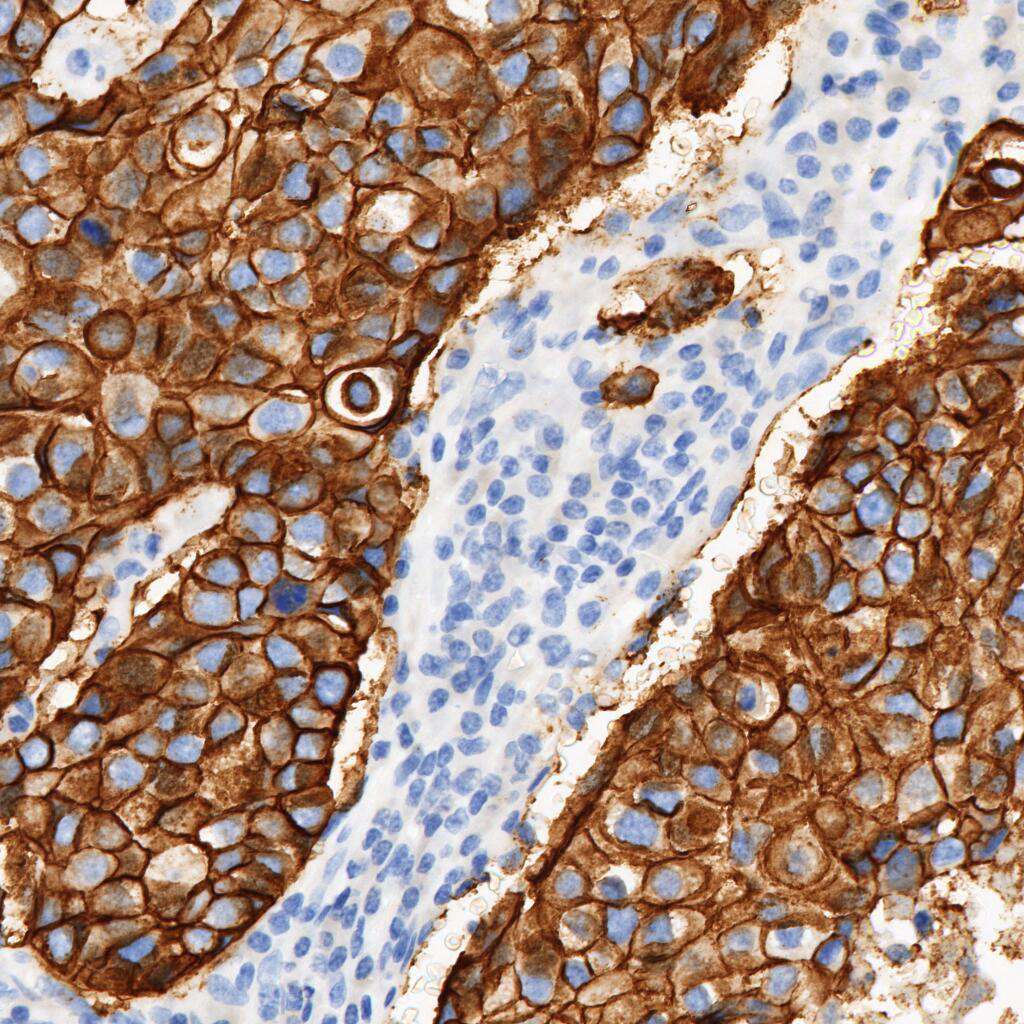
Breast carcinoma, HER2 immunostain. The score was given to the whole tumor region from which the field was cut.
IHC score of the tumor region: 3+
Interpretation: positive